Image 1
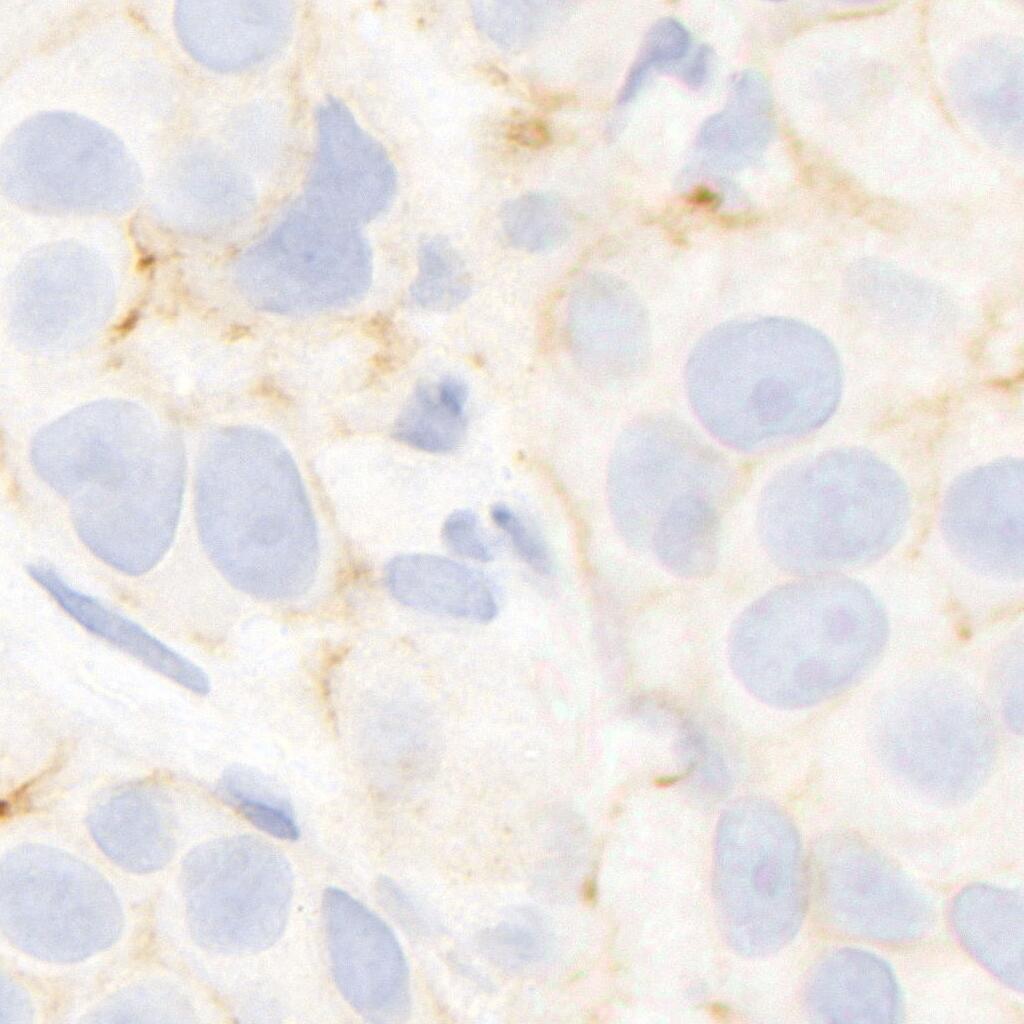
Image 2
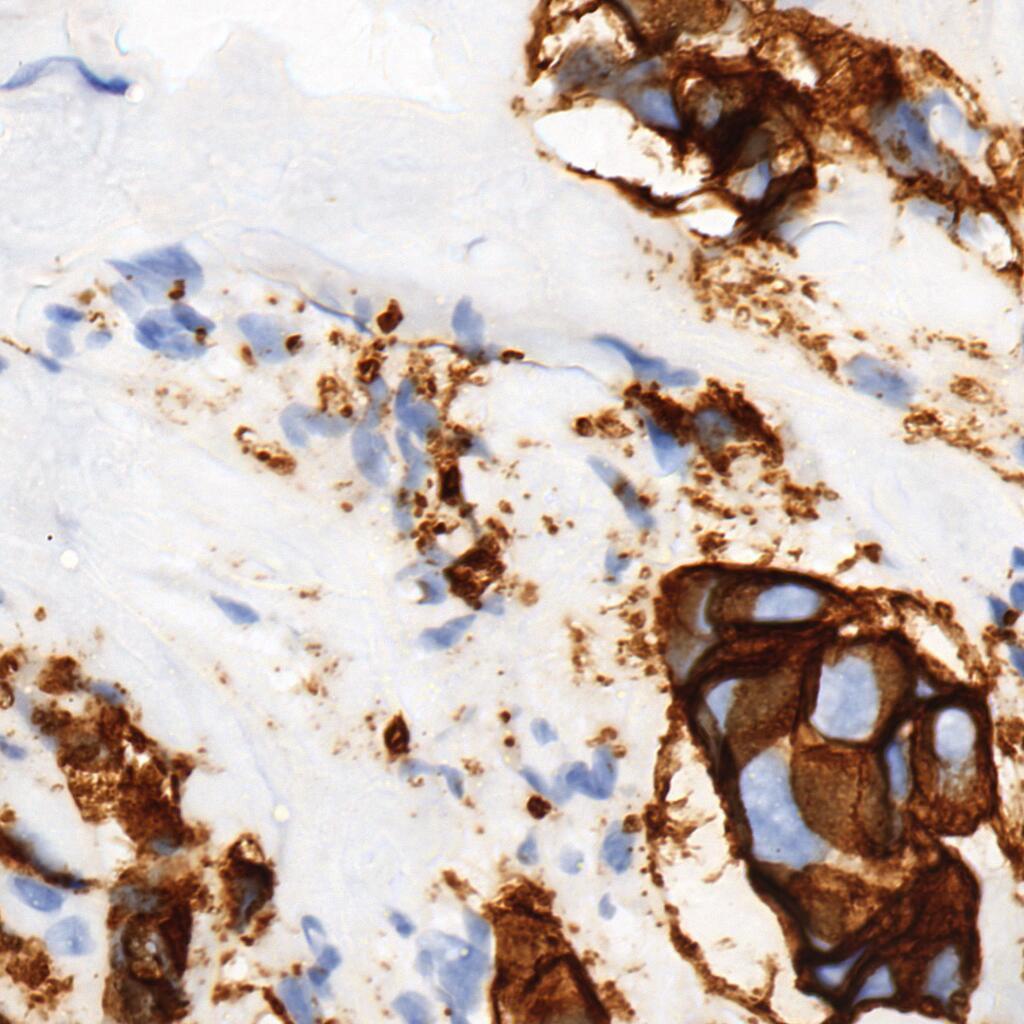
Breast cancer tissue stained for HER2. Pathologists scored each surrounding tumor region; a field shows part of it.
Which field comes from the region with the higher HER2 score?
The region of Image 2 (3+) scores higher than the region of Image 1 (1+).
Image 1: negative.
Image 2: positive.